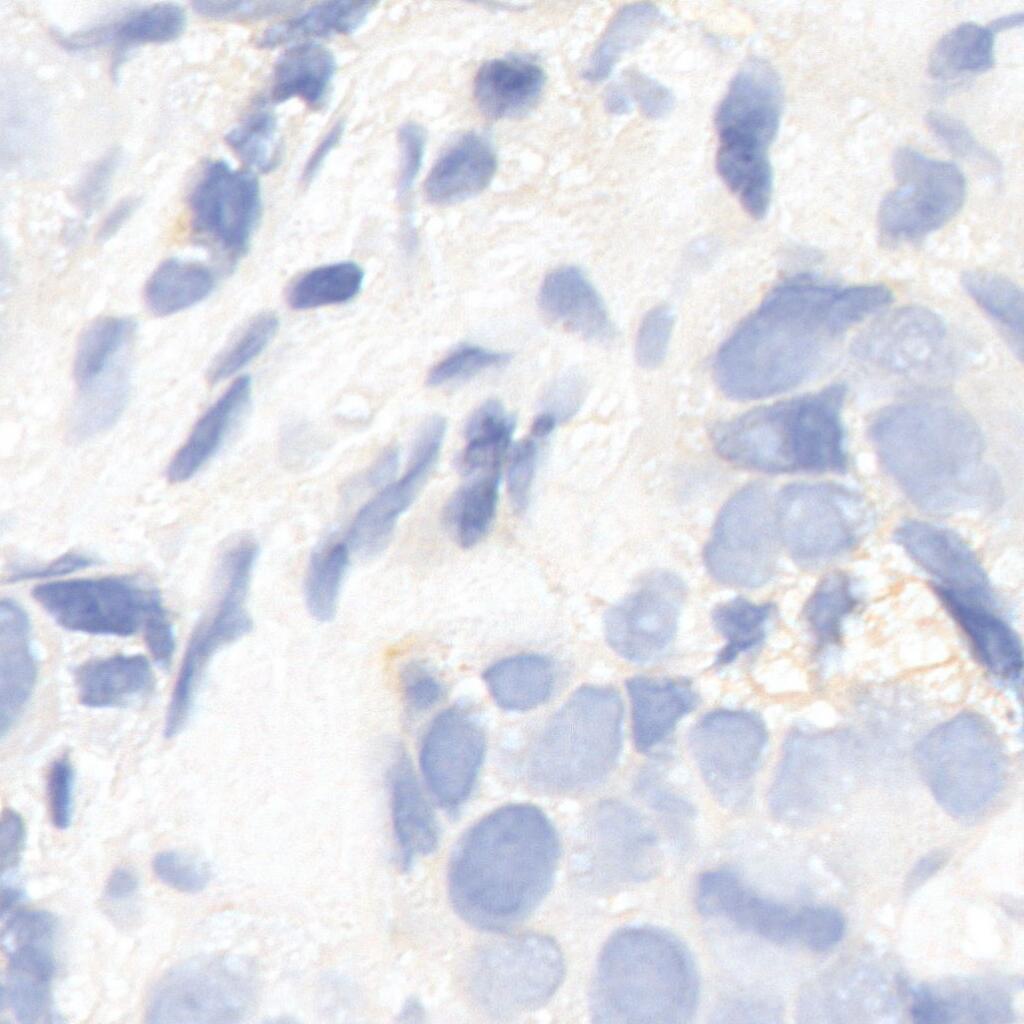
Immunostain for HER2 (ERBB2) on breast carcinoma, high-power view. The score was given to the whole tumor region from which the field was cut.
Region's HER2 IHC score: 0, negative.